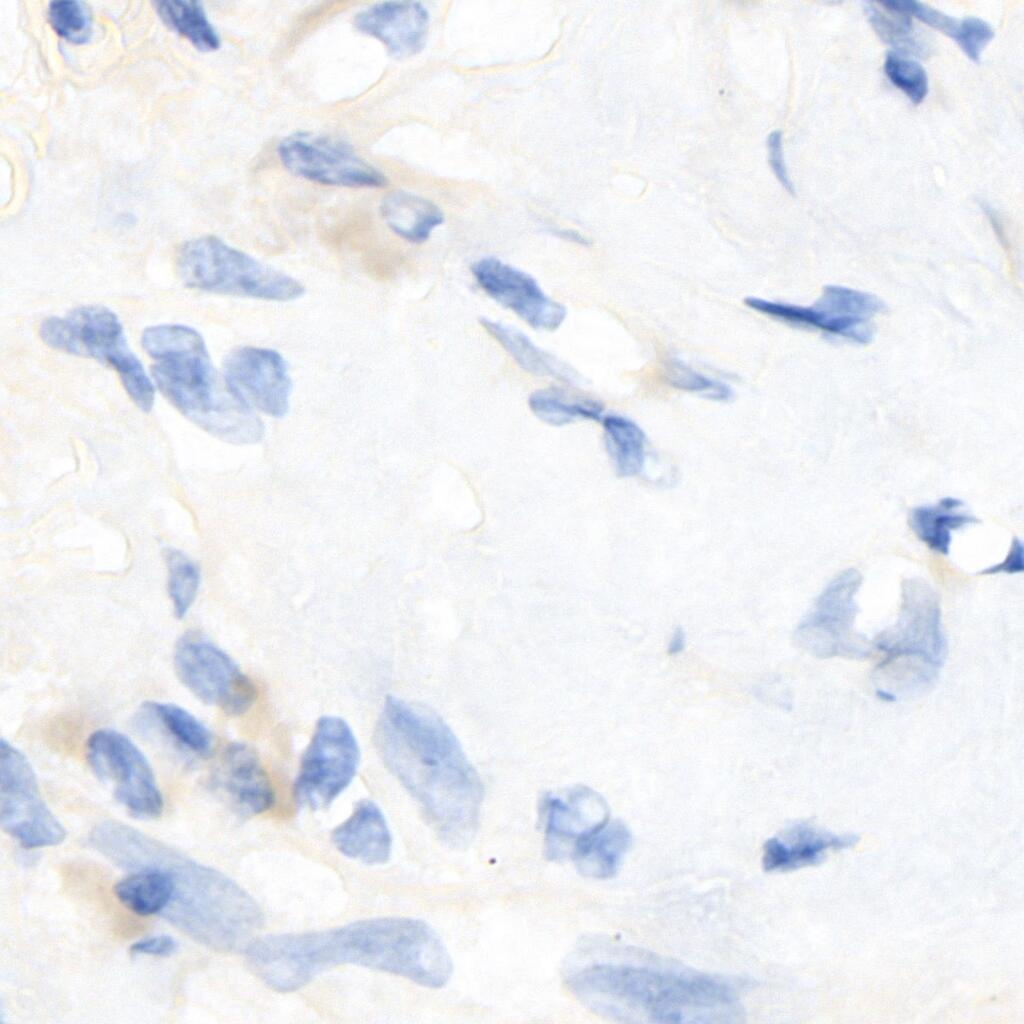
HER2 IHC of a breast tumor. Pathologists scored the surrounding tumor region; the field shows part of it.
IHC score of the tumor region: 0
Interpretation: negative